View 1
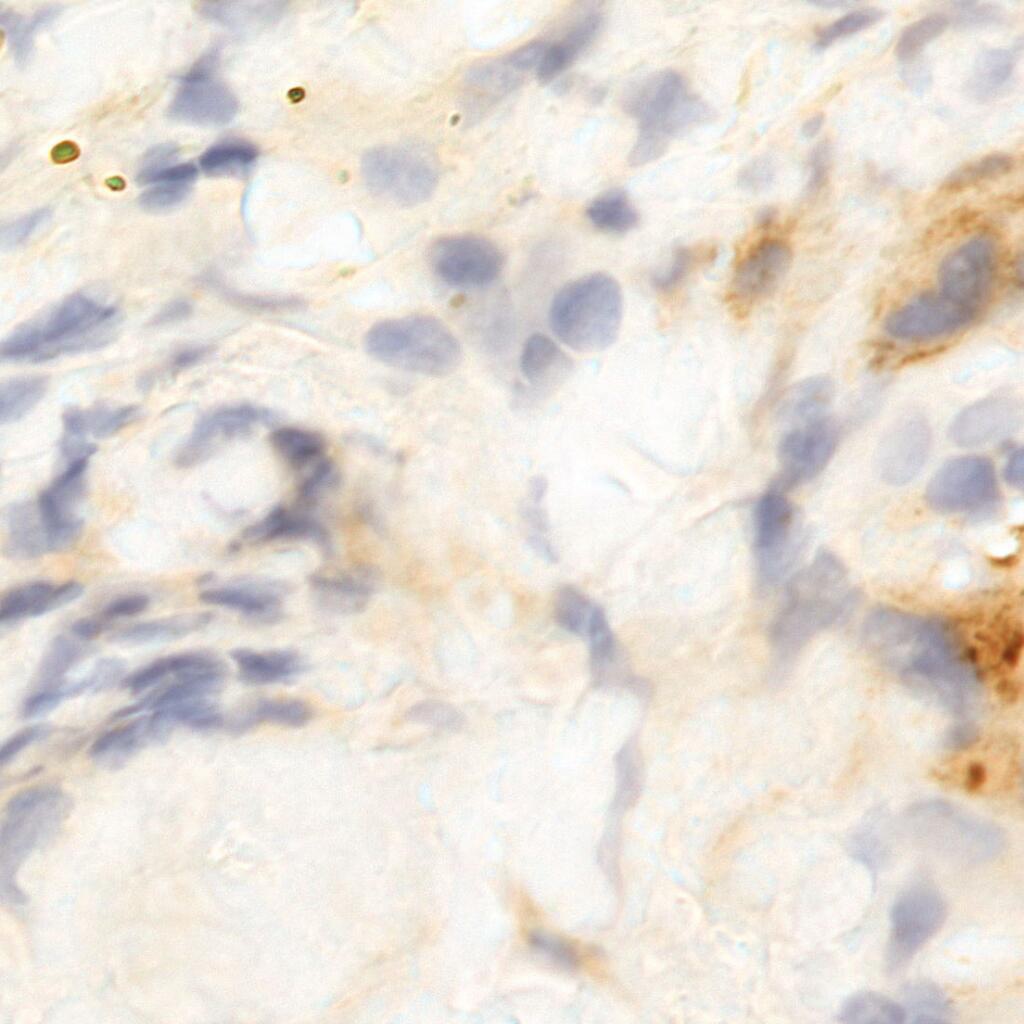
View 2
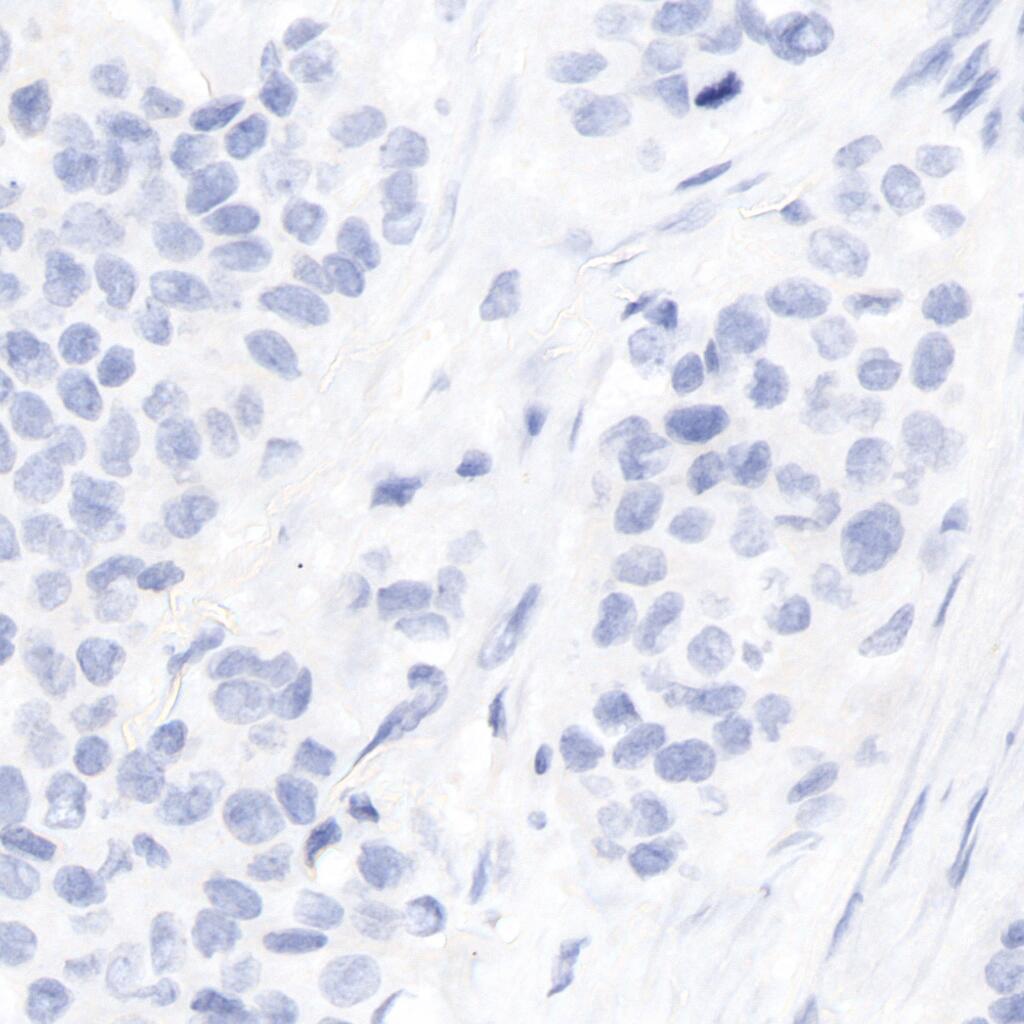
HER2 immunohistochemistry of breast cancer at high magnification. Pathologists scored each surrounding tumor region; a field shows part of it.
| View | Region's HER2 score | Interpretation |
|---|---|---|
| 1 | 1+ | negative |
| 2 | 0 | negative |